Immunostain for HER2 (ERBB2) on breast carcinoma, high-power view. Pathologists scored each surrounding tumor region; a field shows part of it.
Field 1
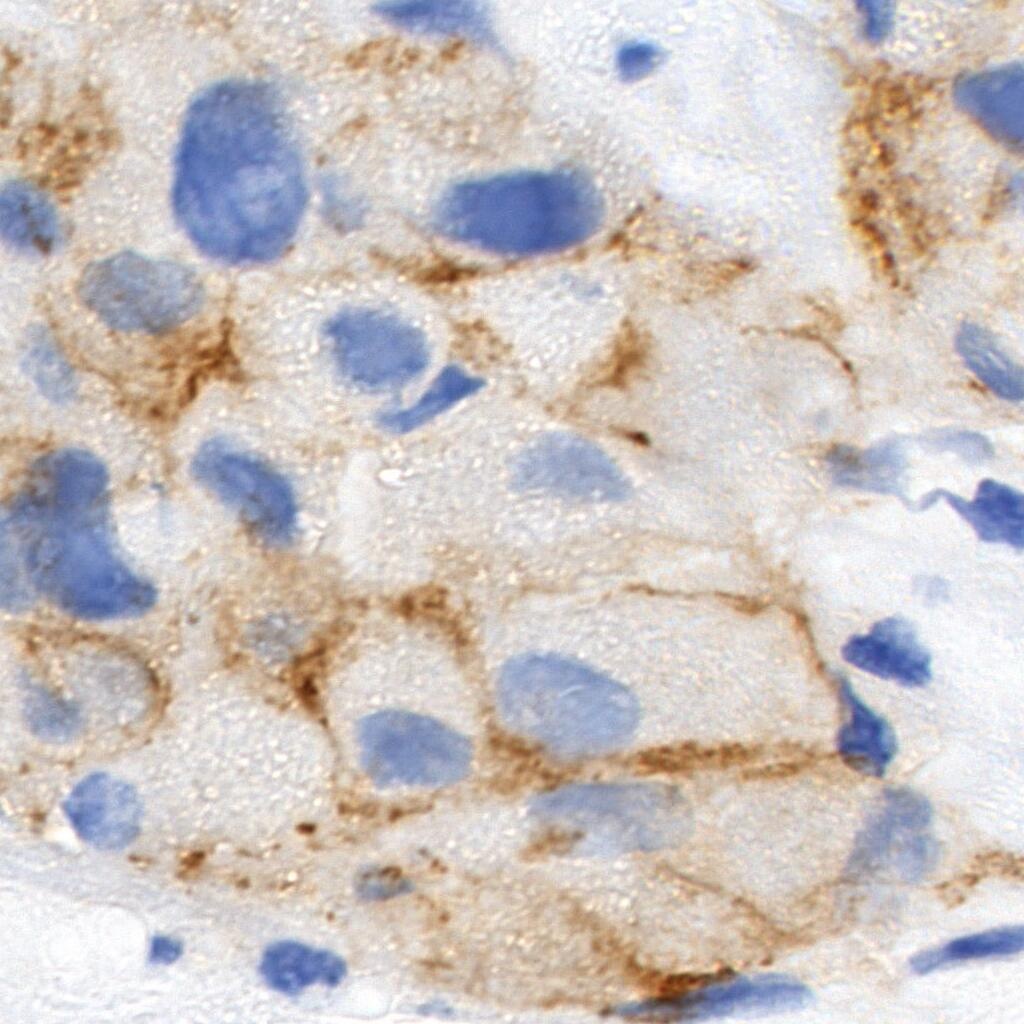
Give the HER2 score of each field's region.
IHC score of the tumor region: 2+, equivocal. This score means weak to moderate circumferential membrane staining in over 10% of tumor cells.
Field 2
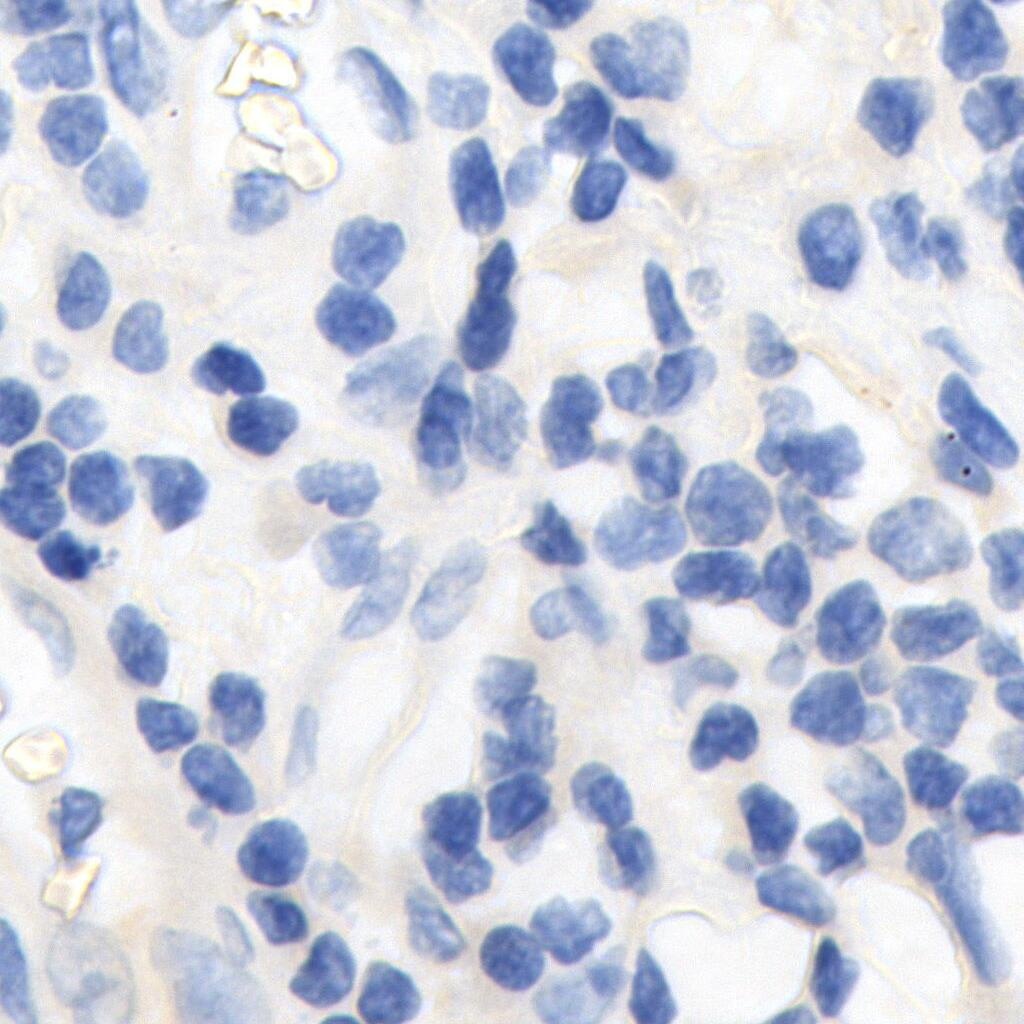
The region is negative for HER2 by immunohistochemistry (score 0).